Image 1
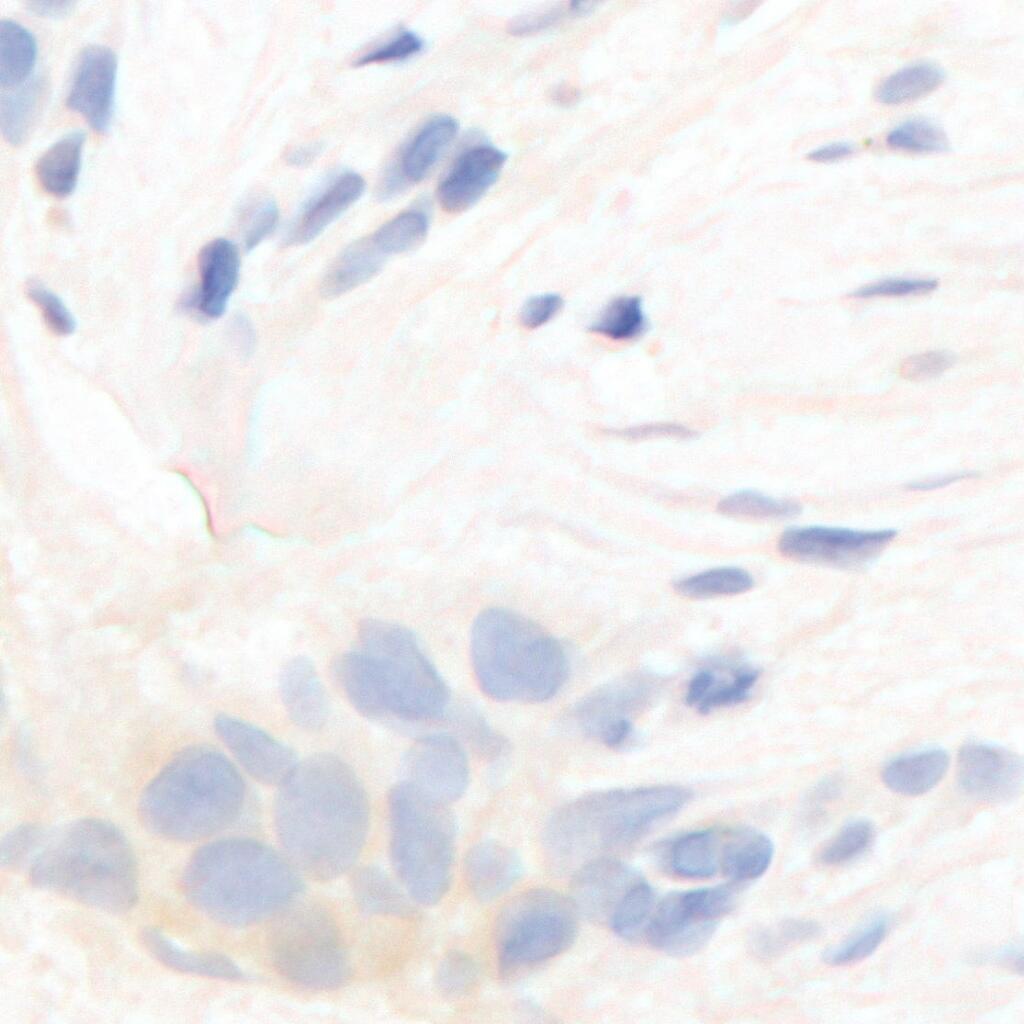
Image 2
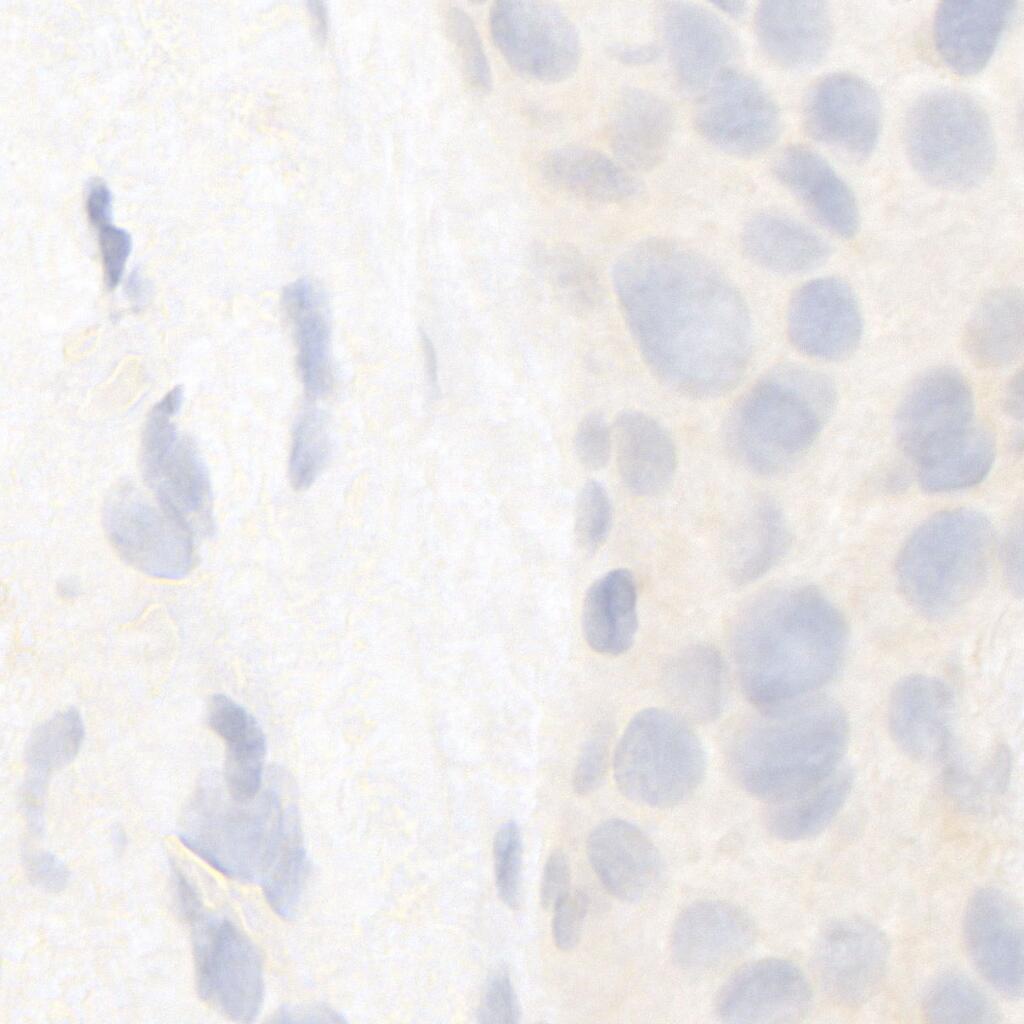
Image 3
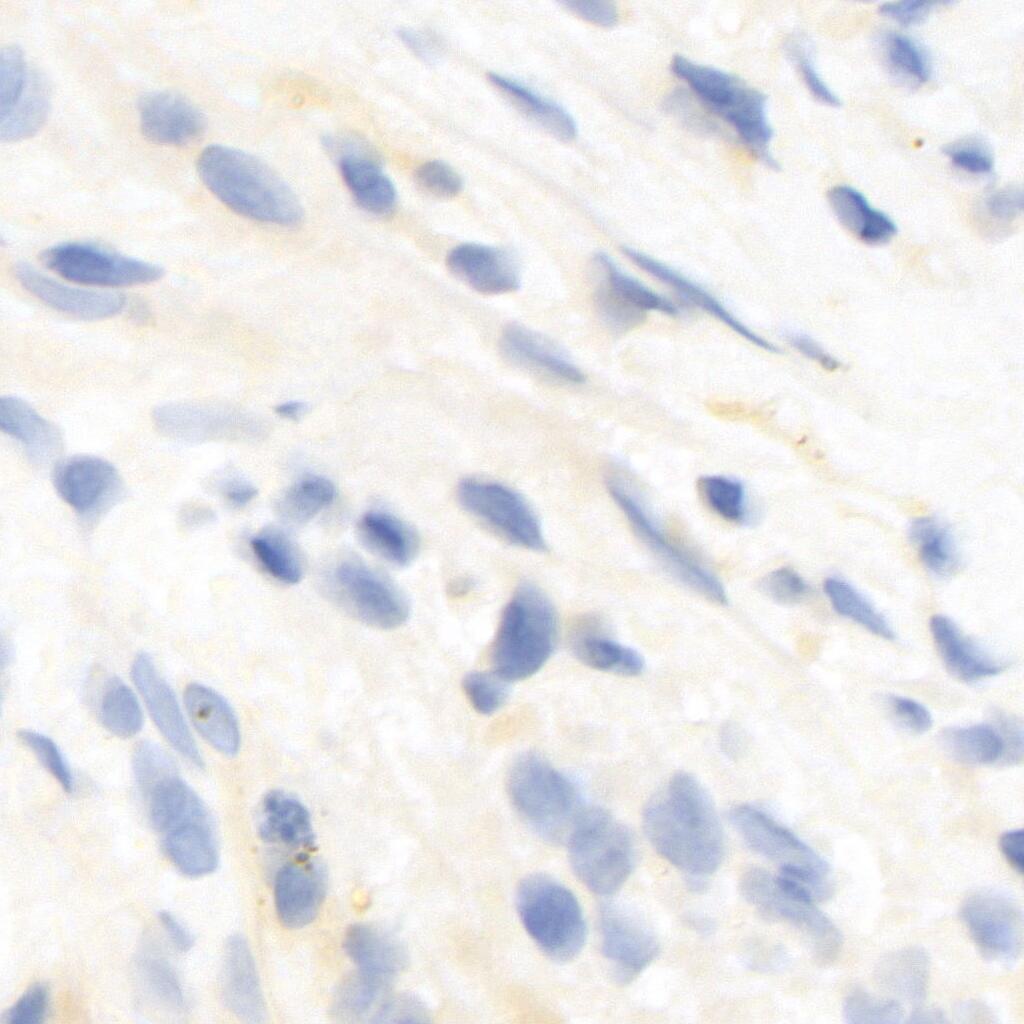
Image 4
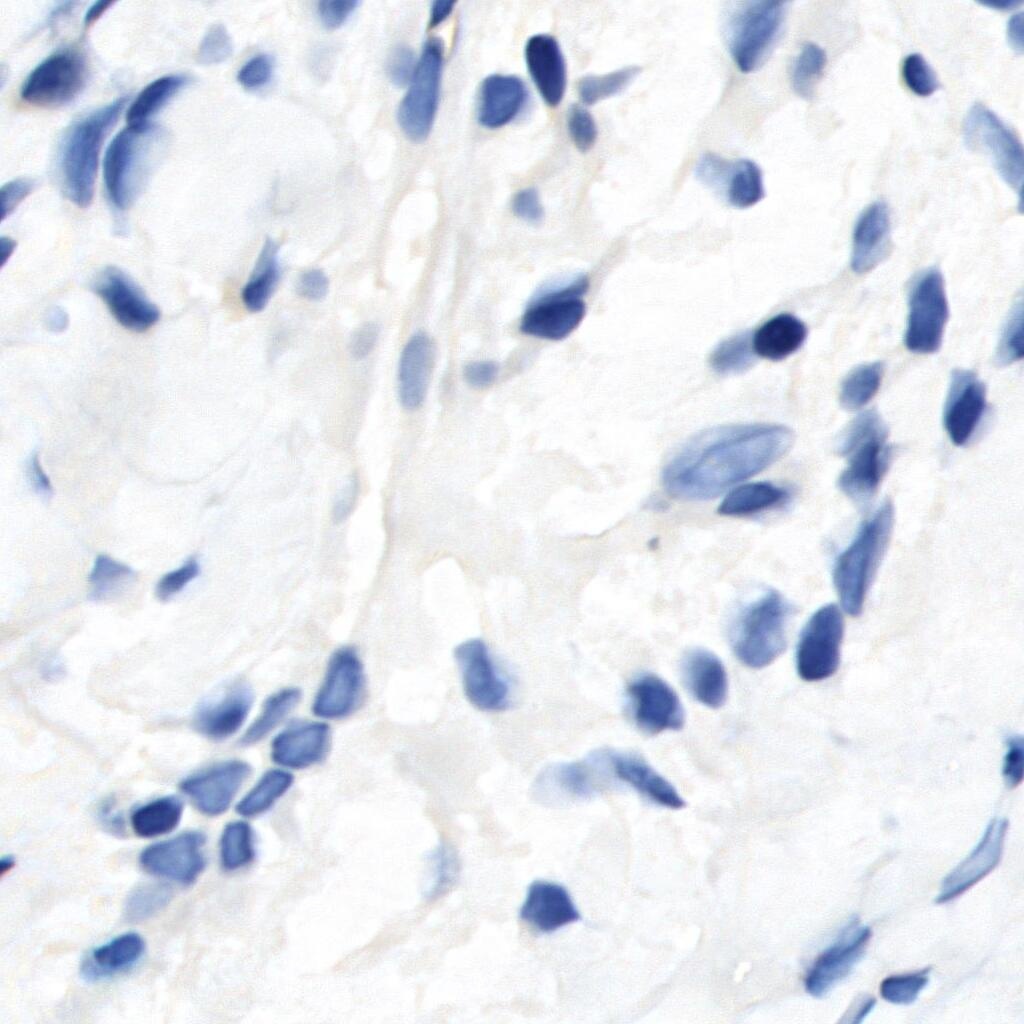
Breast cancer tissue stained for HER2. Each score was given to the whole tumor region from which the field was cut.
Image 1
Region's HER2 IHC score: 0
Interpretation: negative
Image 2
IHC score of the tumor region: 0
Interpretation: negative
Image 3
HER2 score of the region: 0
Interpretation: negative
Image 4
Region's HER2 IHC score: 0
Interpretation: negative